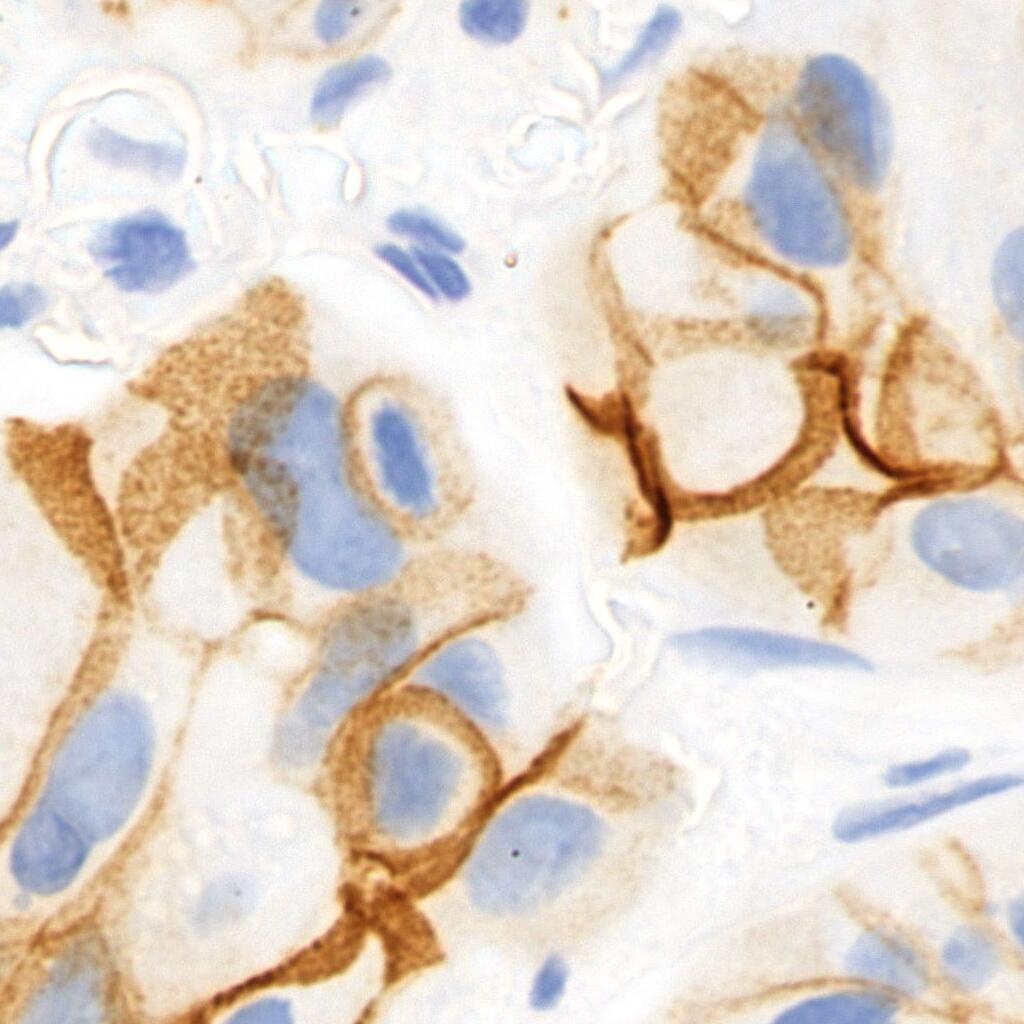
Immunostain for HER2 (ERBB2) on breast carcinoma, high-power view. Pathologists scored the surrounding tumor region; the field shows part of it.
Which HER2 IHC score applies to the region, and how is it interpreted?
The region scores 2+, a score defined as weak to moderate complete membrane staining in more than 10% of tumor cells. The result is equivocal.